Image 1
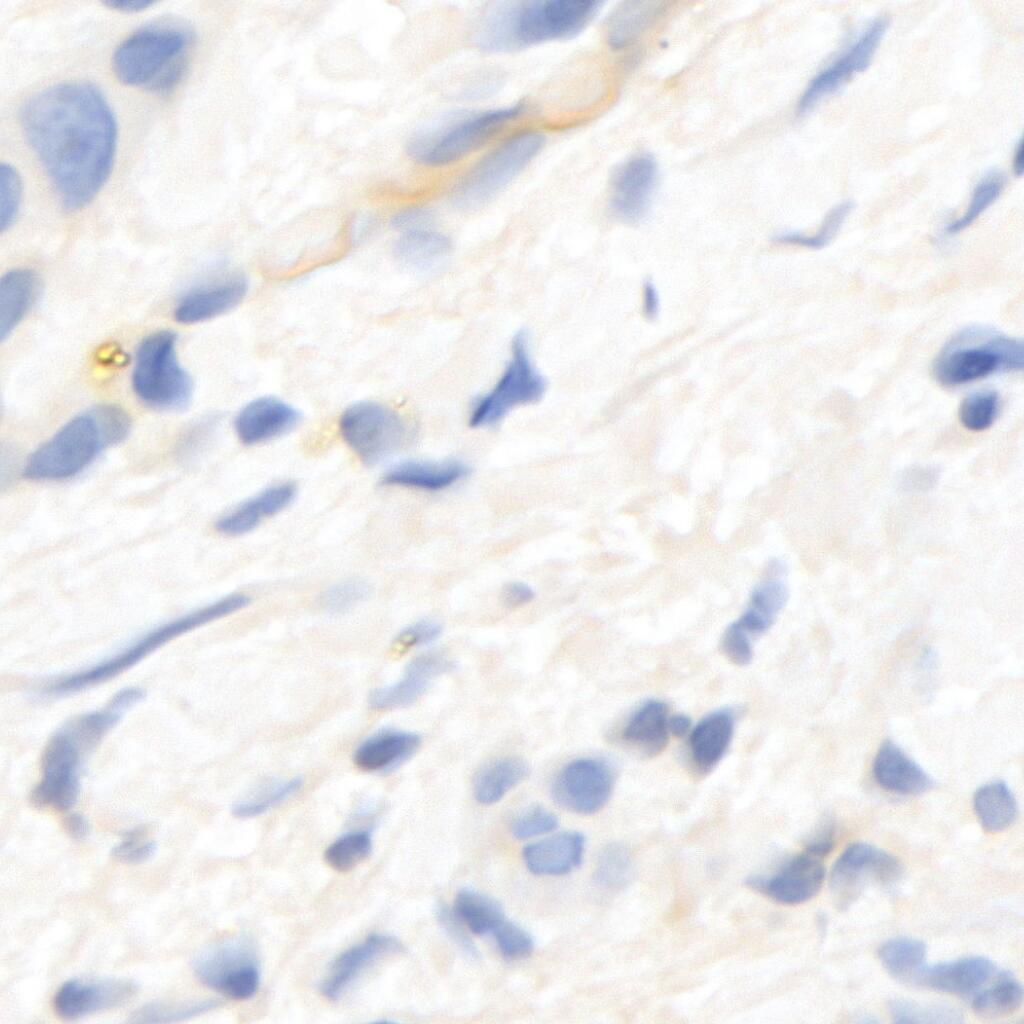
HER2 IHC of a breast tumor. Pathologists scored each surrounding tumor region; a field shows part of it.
{"region_her2_ihc_score": "0", "interpretation": "negative"}
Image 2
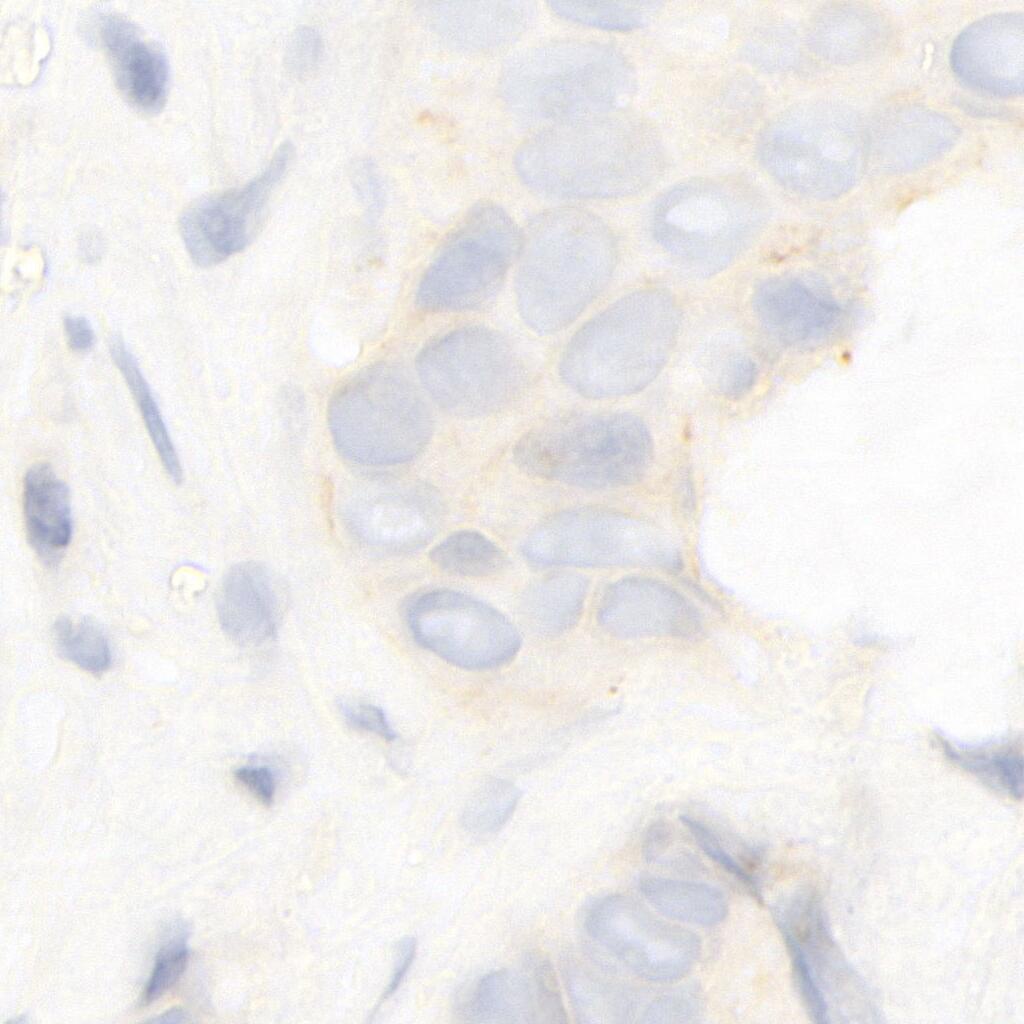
{"region_her2_score": "0", "interpretation": "negative"}